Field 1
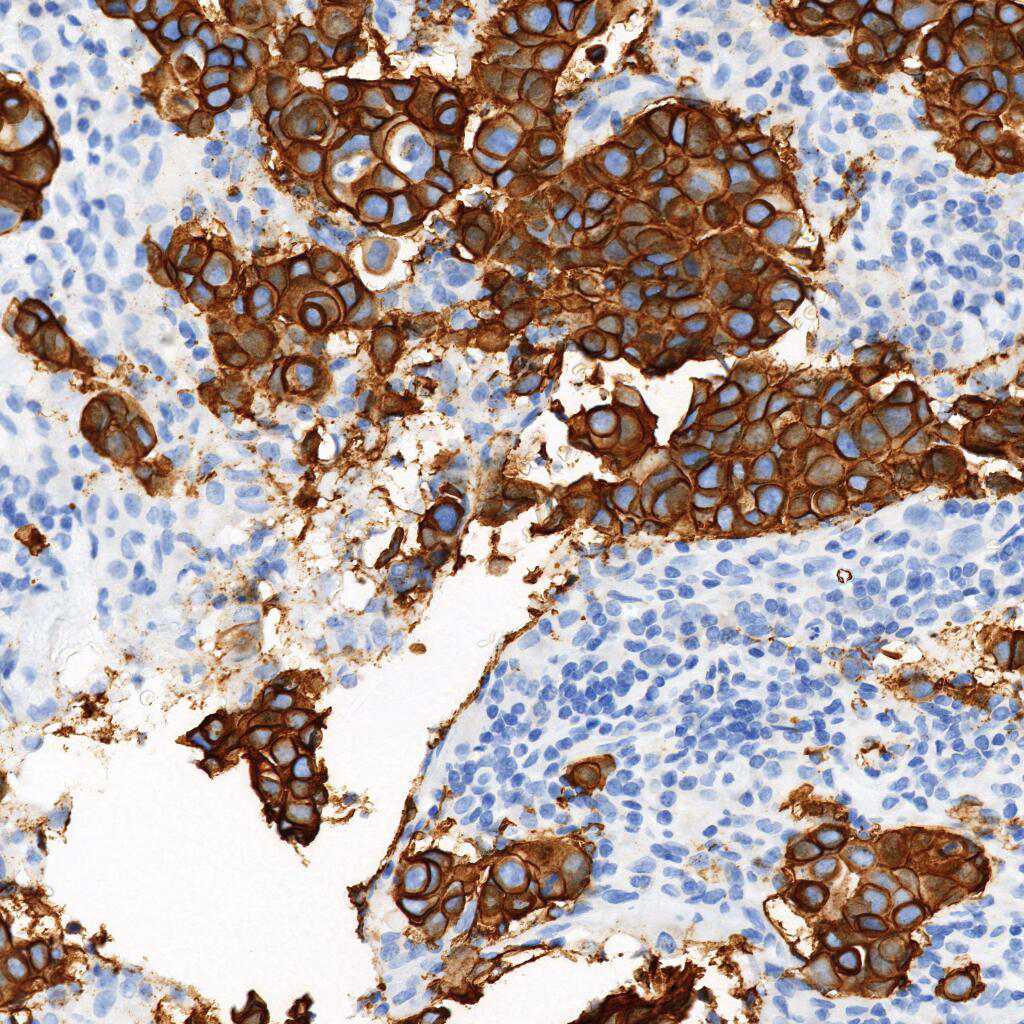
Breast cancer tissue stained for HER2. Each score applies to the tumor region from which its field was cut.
The region scores 3+, which is positive. One field does not decide a patient's score, which is read over all tumor cells in the specimen.
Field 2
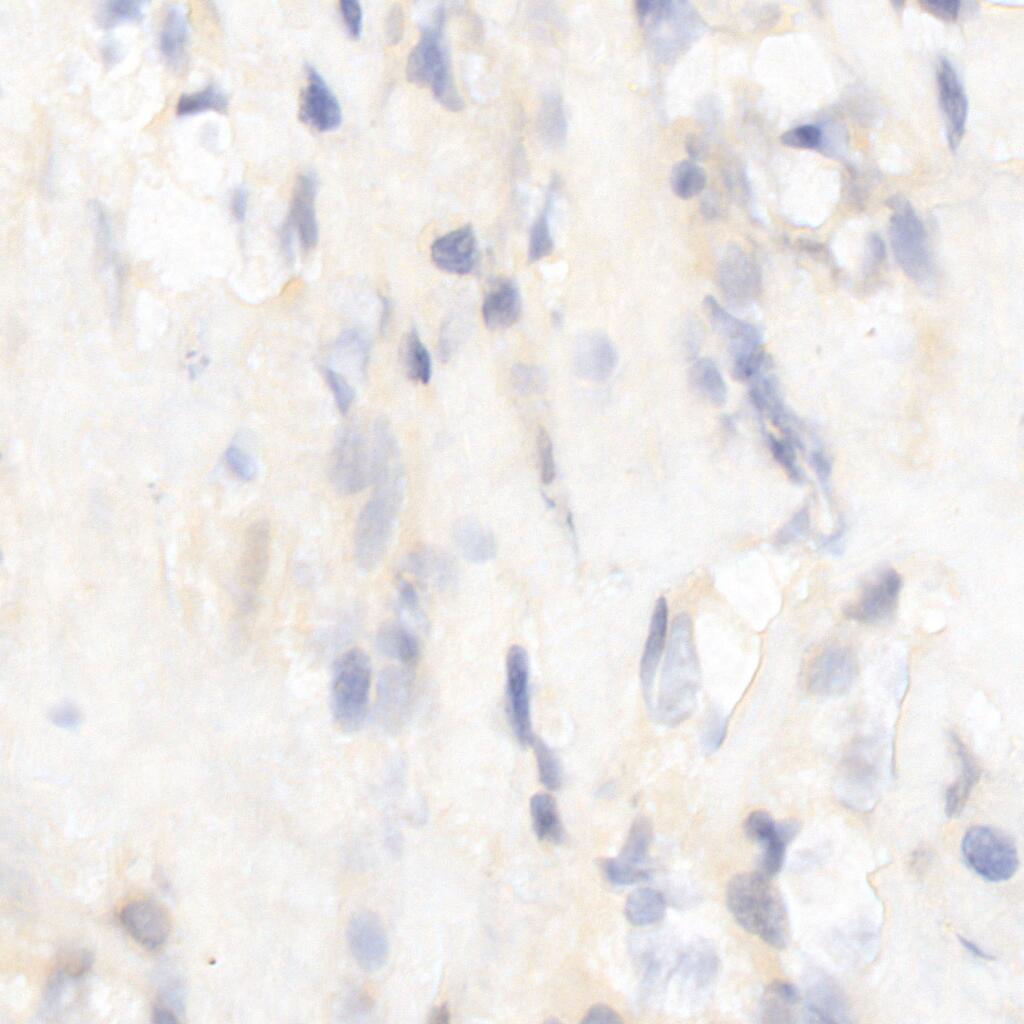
Region's HER2 IHC score: 0 (negative).